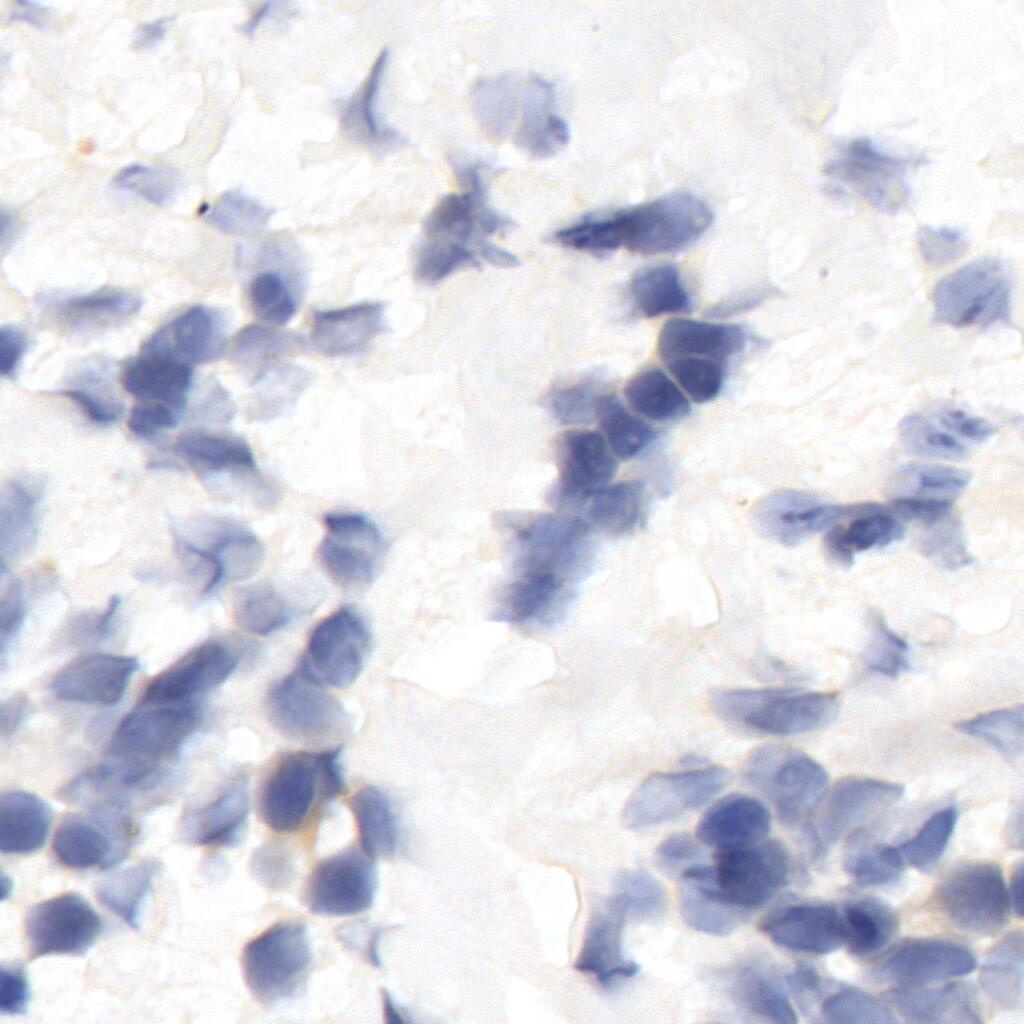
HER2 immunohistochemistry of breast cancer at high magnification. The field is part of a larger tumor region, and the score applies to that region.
IHC score of the tumor region: 0
Interpretation: negative